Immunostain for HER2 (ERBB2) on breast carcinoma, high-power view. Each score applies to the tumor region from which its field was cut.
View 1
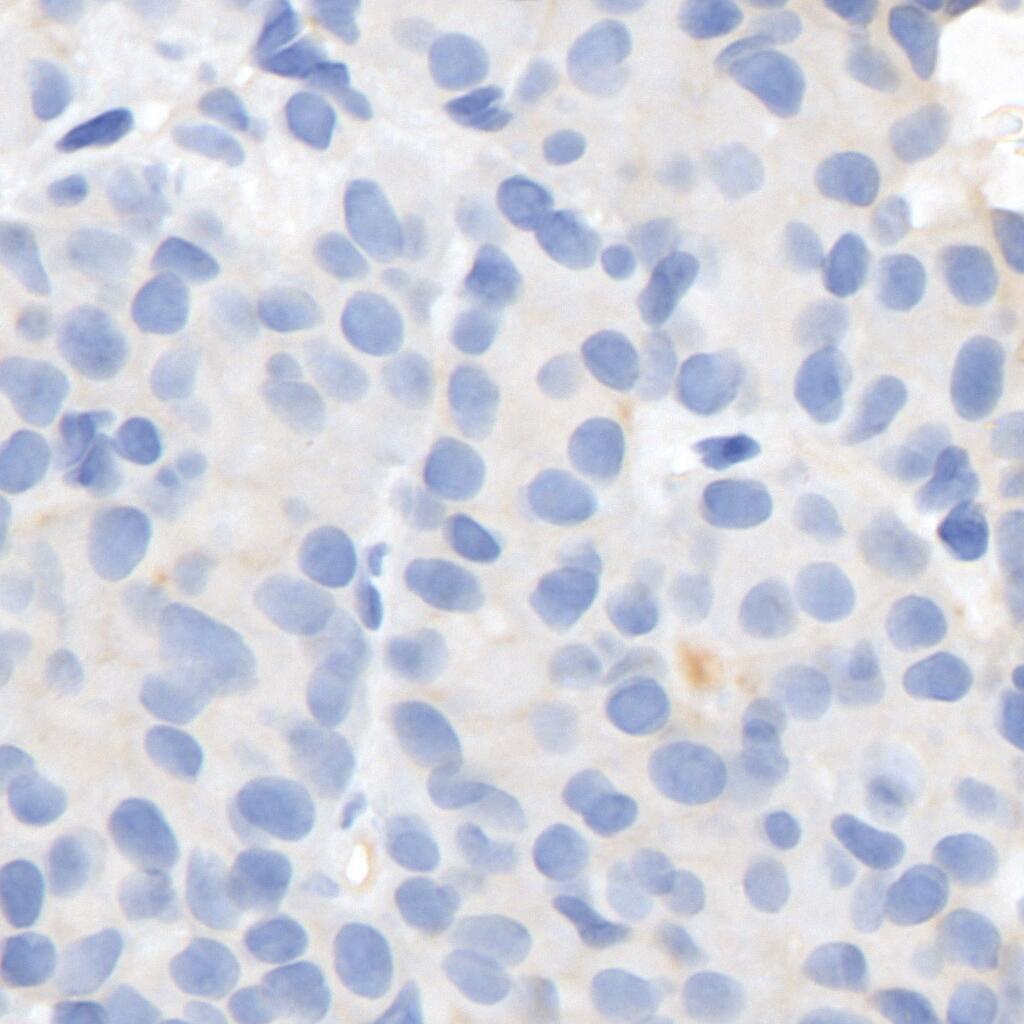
IHC score of the tumor region: 0 (negative). One field does not decide a patient's score, which is read over all tumor cells in the specimen.
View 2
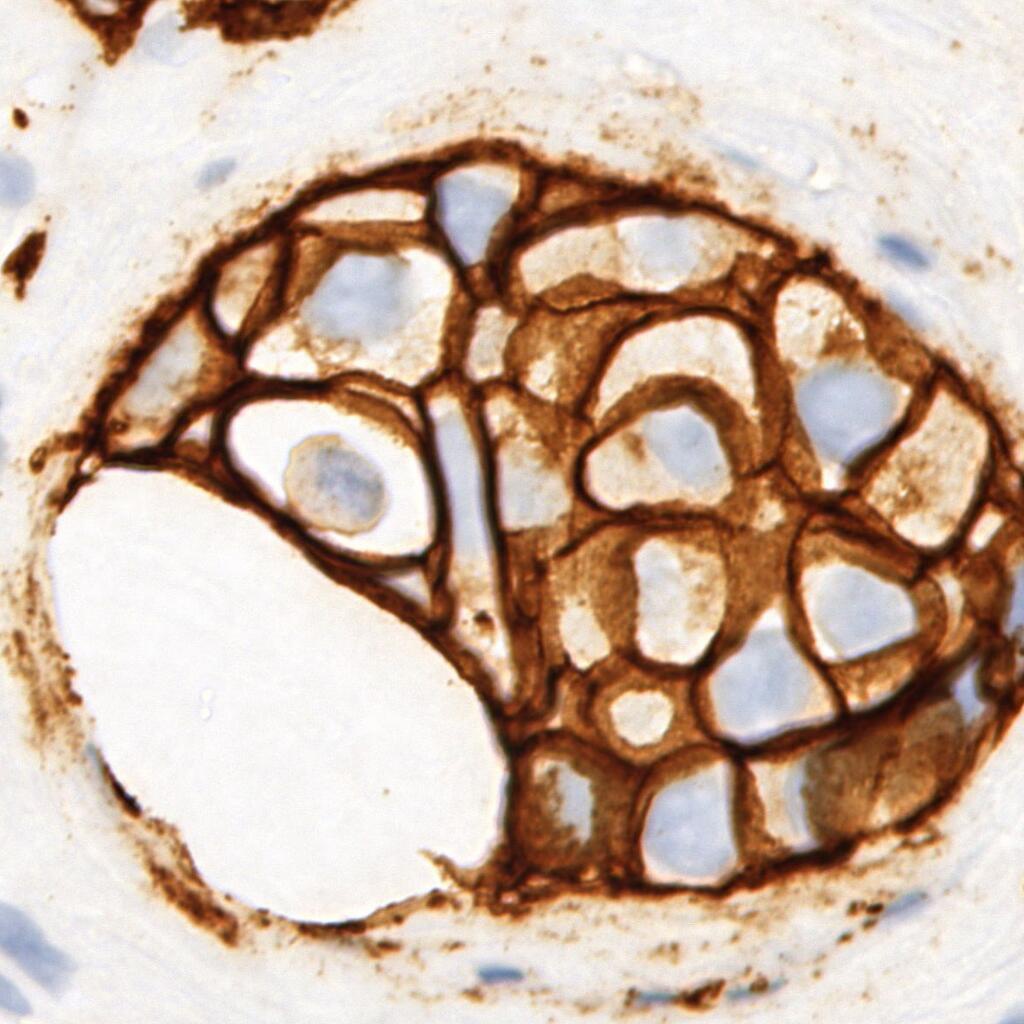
The region is positive for HER2 by immunohistochemistry (score 3+).
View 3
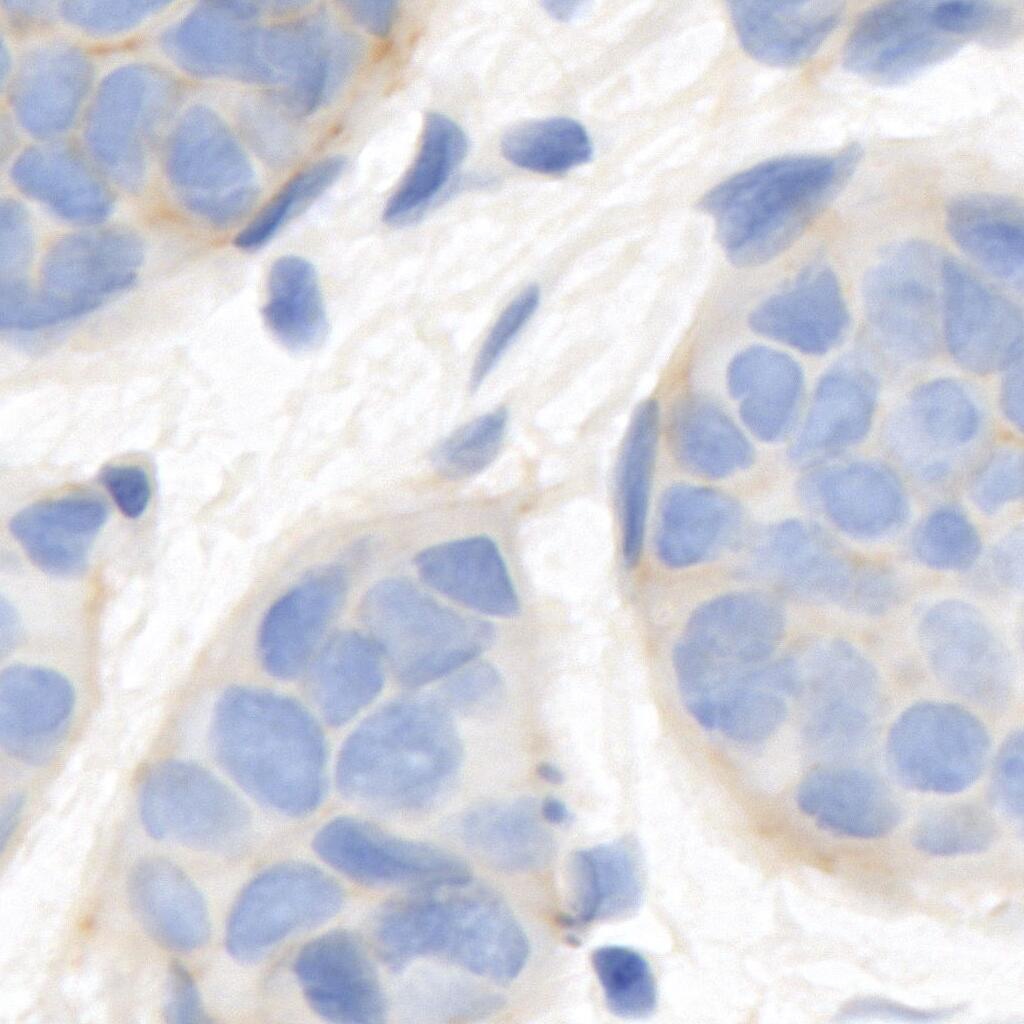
Region's HER2 IHC score: 1+, negative.